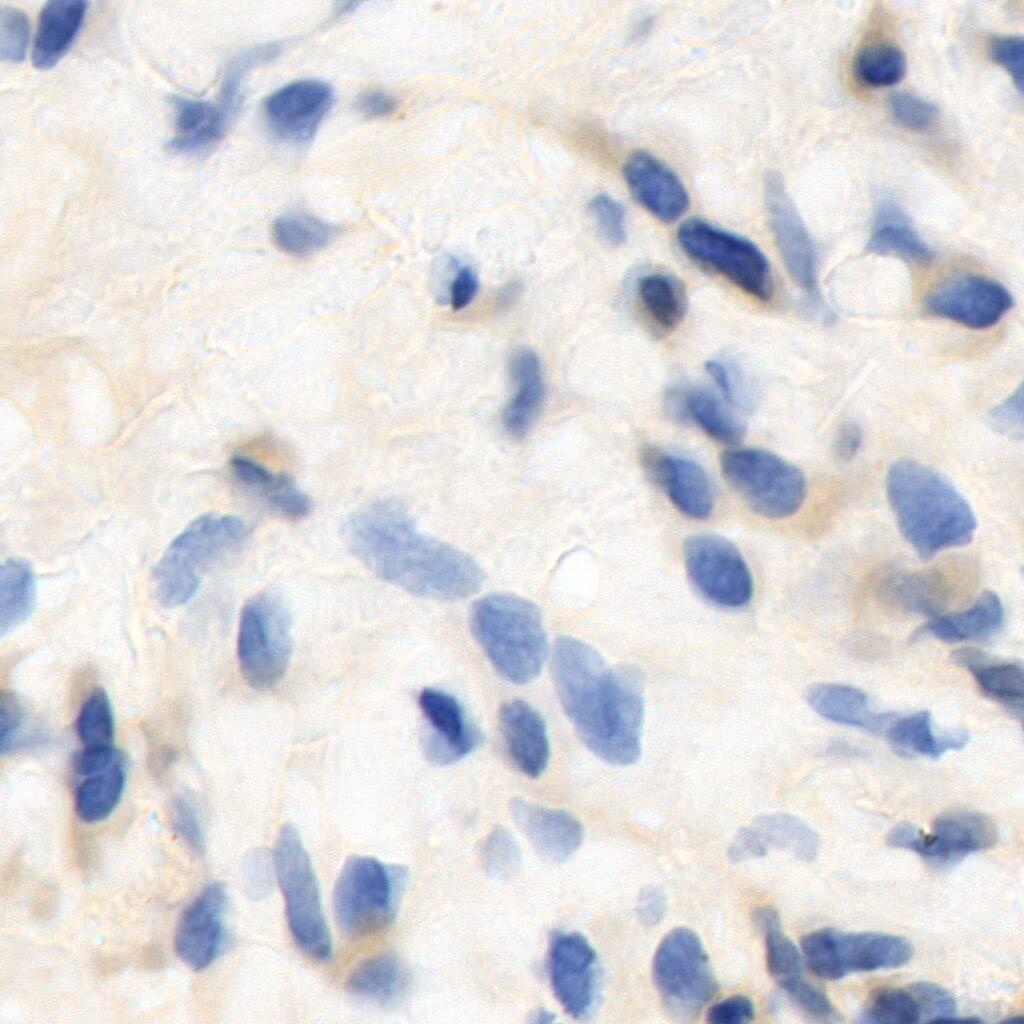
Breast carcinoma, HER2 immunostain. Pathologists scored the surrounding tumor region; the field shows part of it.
IHC score of the tumor region: 0
Interpretation: negative